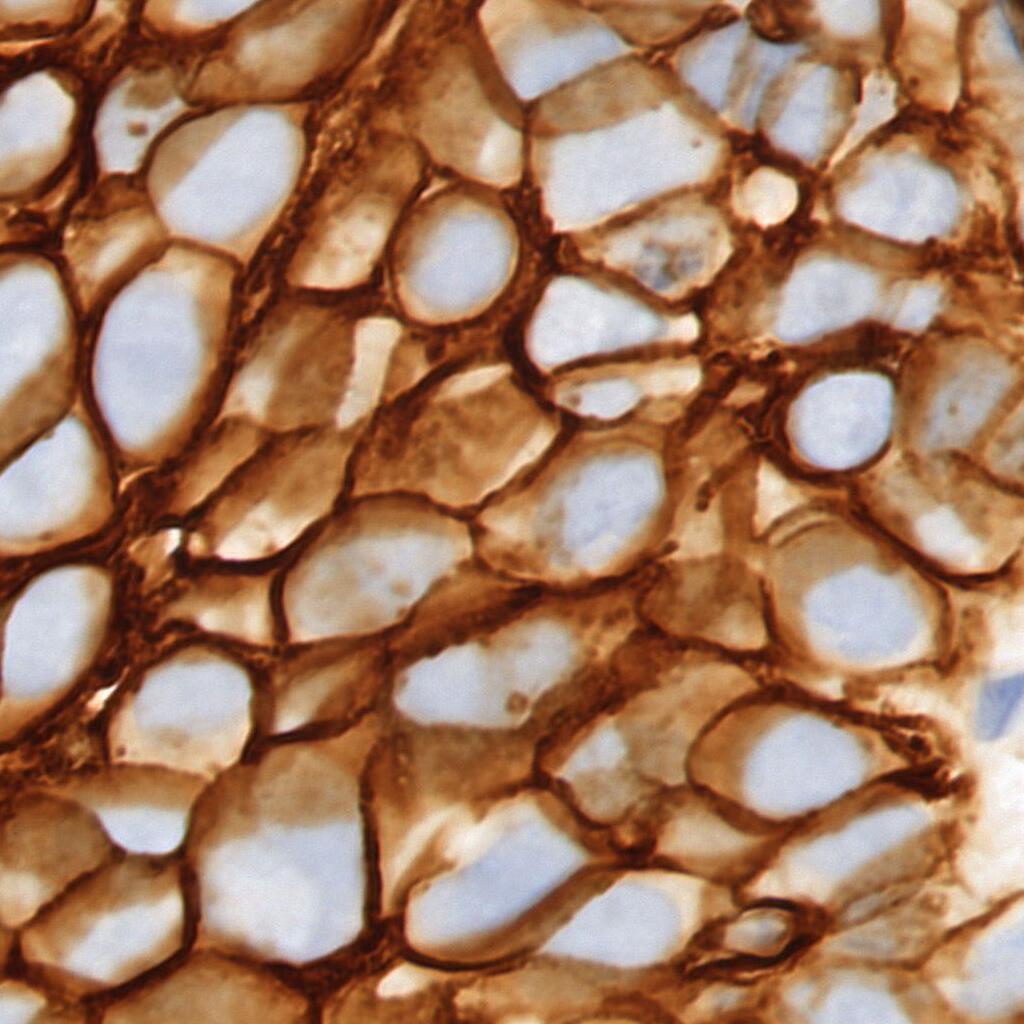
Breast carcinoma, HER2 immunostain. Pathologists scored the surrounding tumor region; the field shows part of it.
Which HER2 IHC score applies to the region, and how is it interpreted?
The region is positive for HER2 by immunohistochemistry (score 3+).